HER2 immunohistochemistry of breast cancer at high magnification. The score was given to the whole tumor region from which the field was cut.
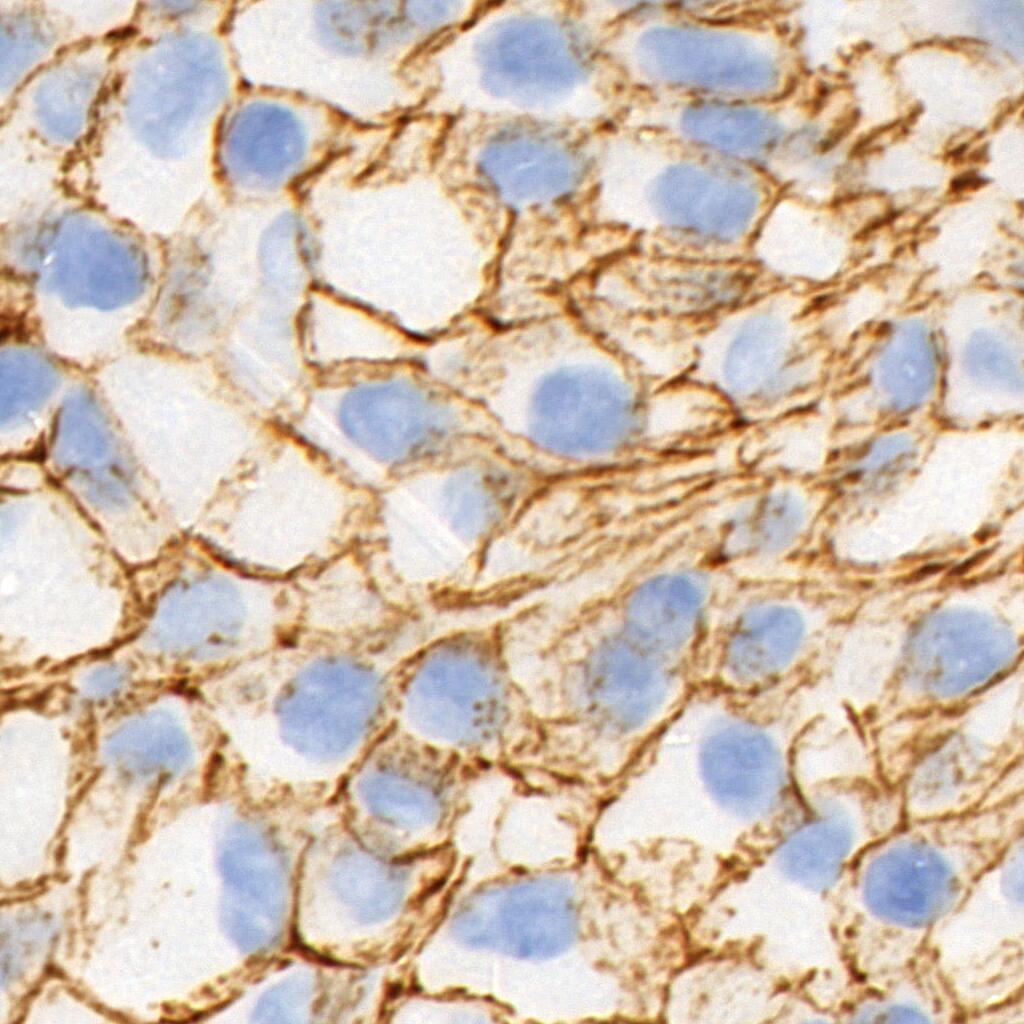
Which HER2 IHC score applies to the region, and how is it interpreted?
IHC score of the tumor region: 2+, equivocal. This score means weak to moderate circumferential membrane staining in over 10% of tumor cells.